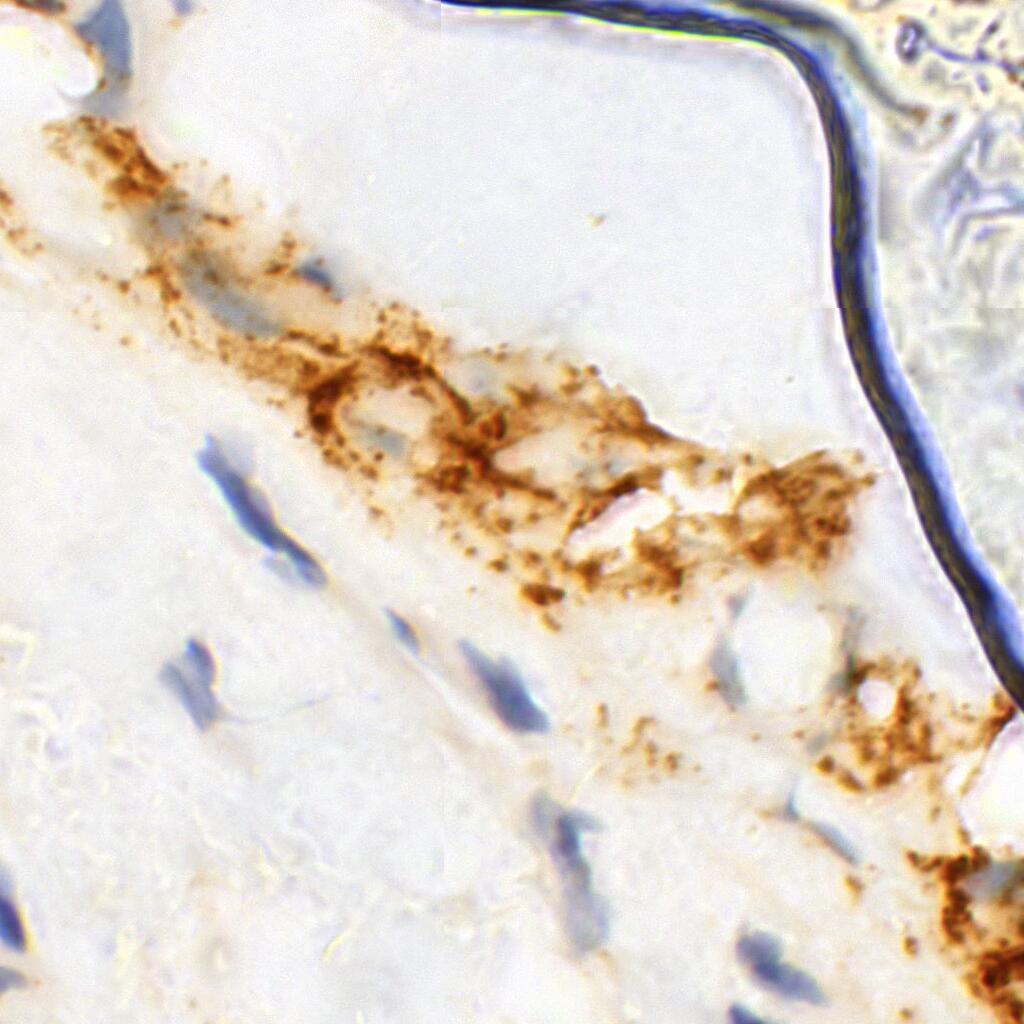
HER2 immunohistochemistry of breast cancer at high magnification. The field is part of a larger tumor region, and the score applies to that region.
The region scores 1+, which is negative.